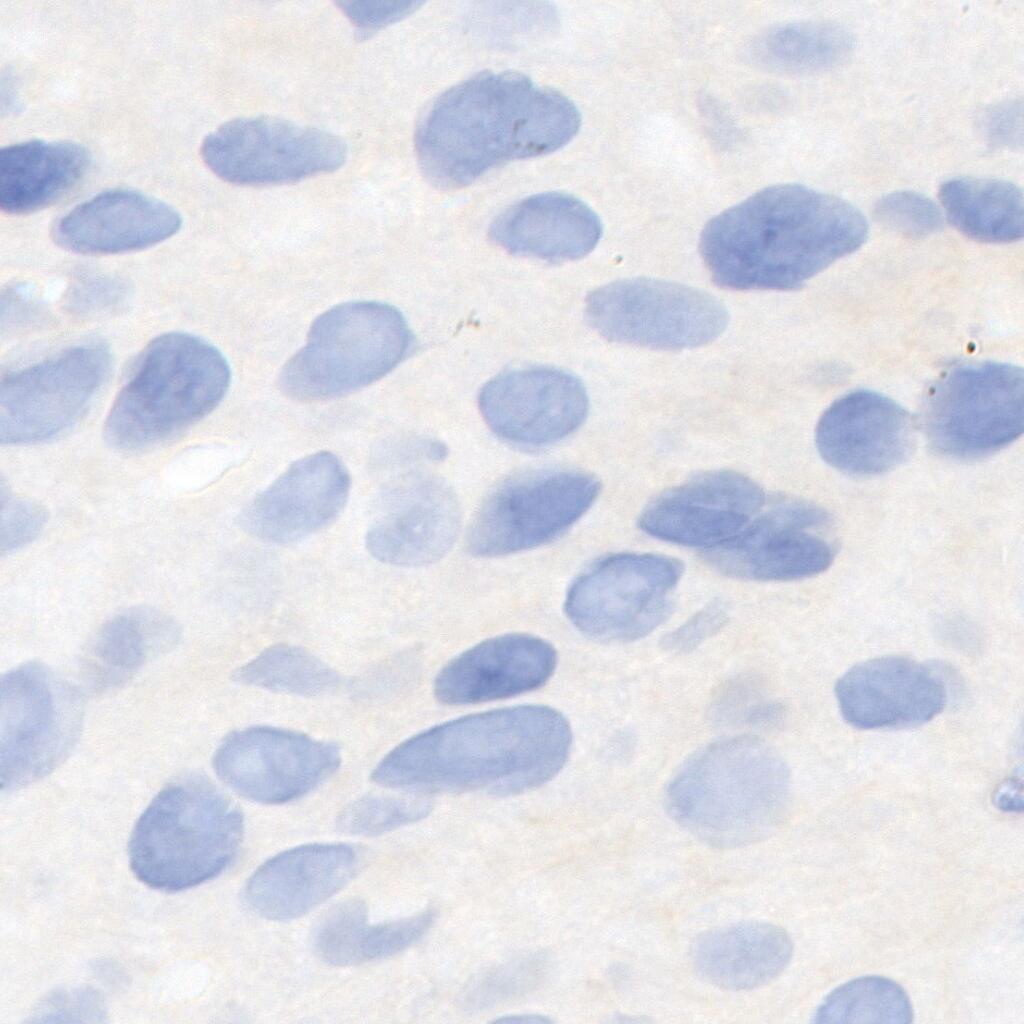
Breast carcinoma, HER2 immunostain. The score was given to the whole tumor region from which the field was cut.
IHC score of the tumor region: 0
Interpretation: negative